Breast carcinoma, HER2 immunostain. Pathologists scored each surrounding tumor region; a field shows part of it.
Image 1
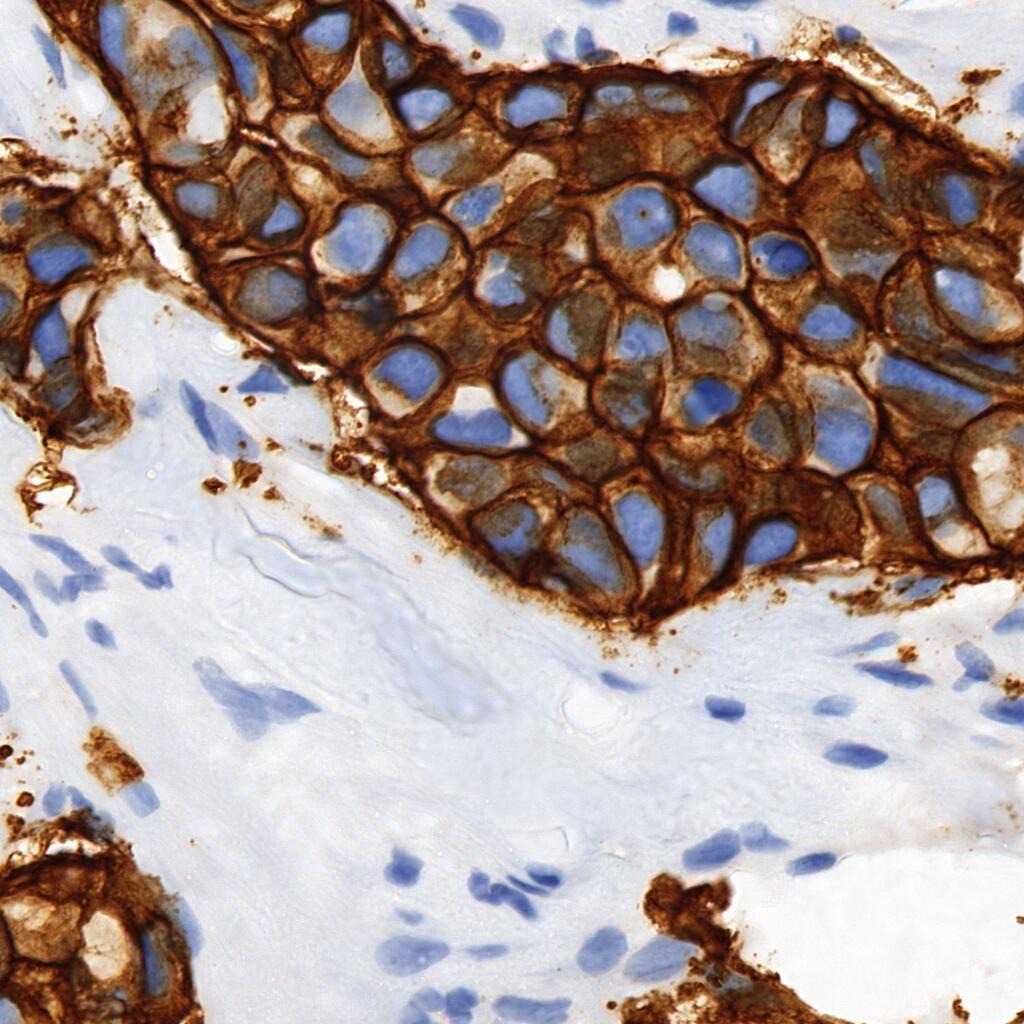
IHC score of the tumor region: 3+, positive. A patient's HER2 score is read over the whole tumor, not one field.
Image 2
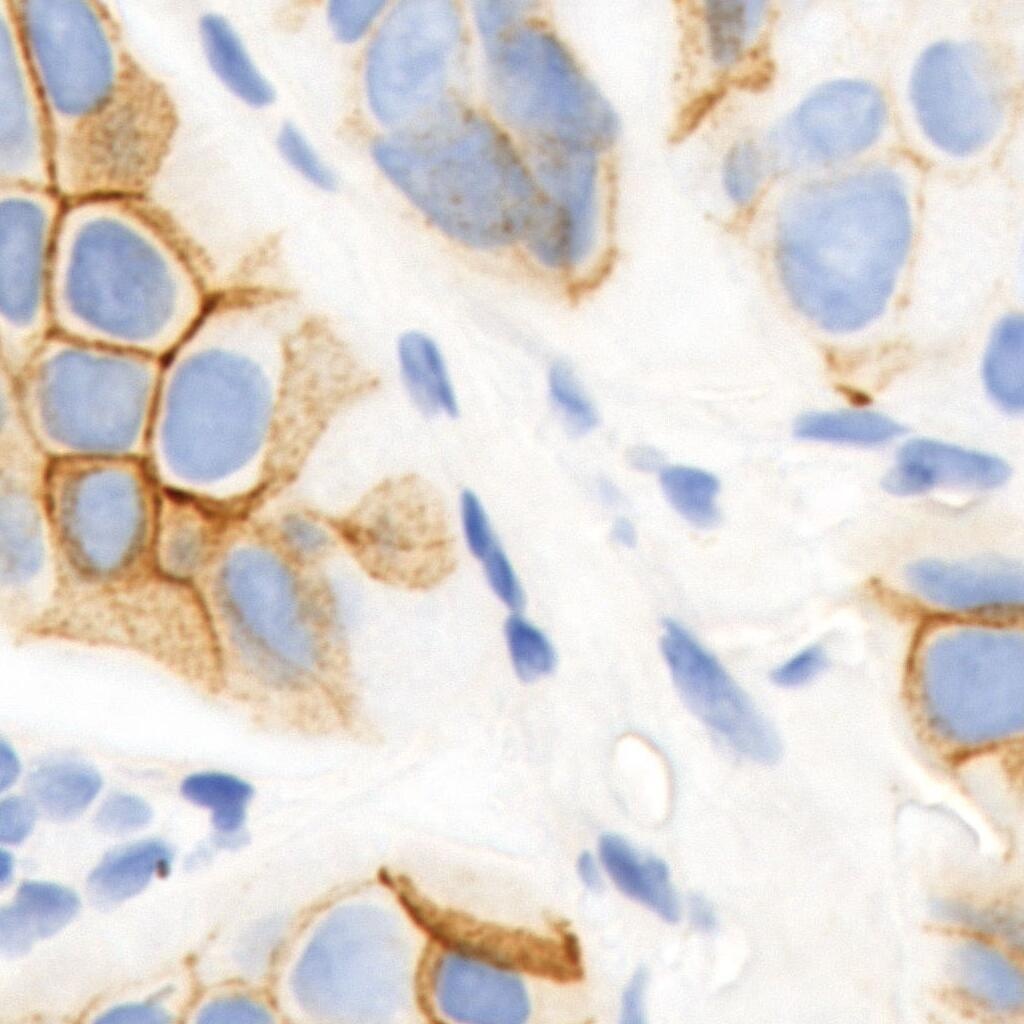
Region's HER2 IHC score: 2+ (equivocal).
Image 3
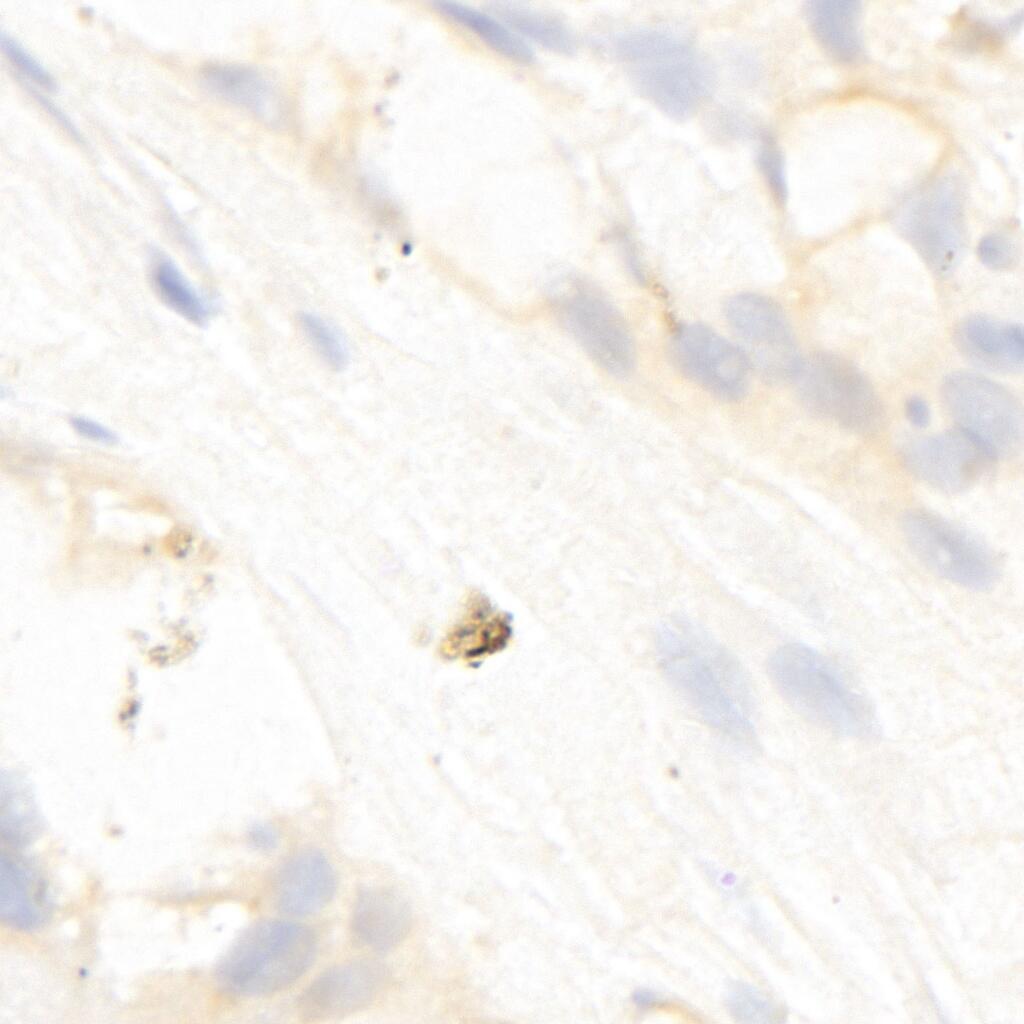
HER2 score of the region: 0, negative.